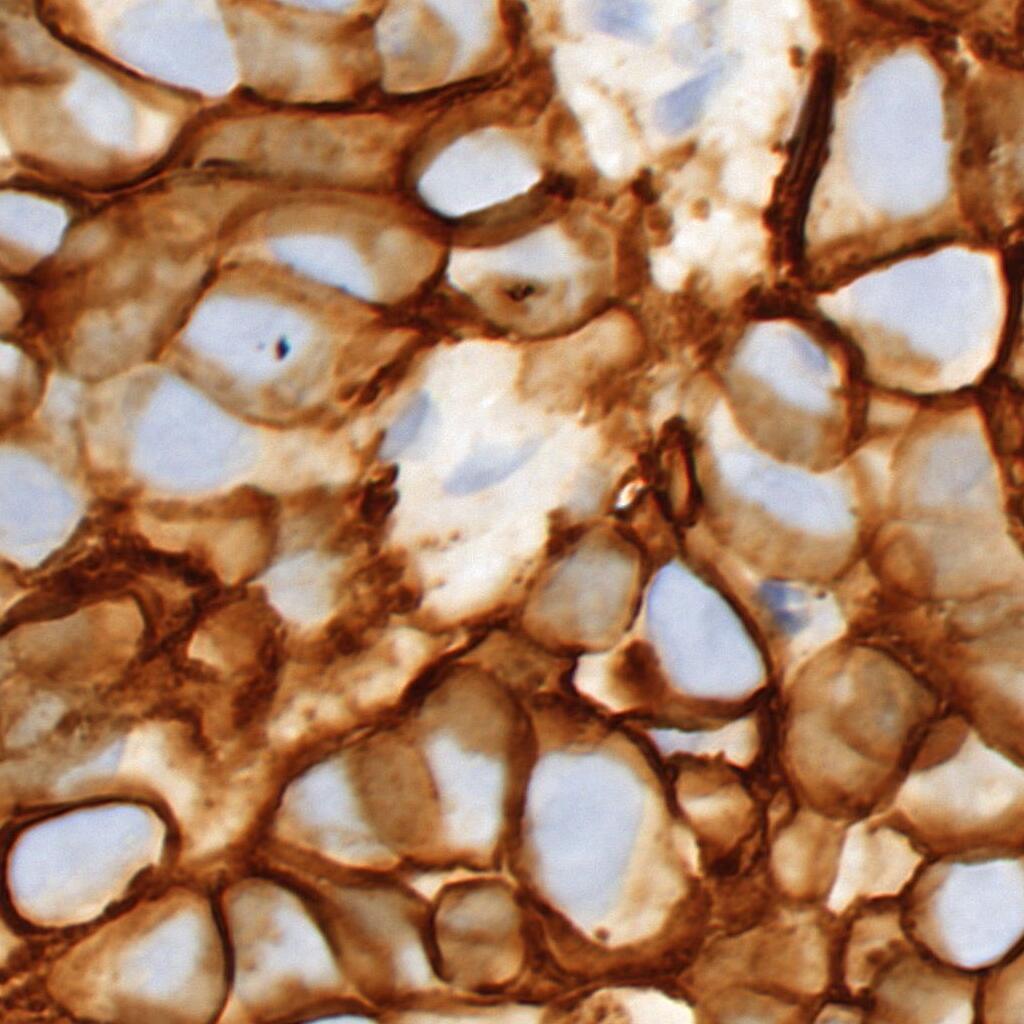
Breast carcinoma, HER2 immunostain.
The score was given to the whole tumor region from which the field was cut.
{"region_her2_score": "3+", "interpretation": "positive"}